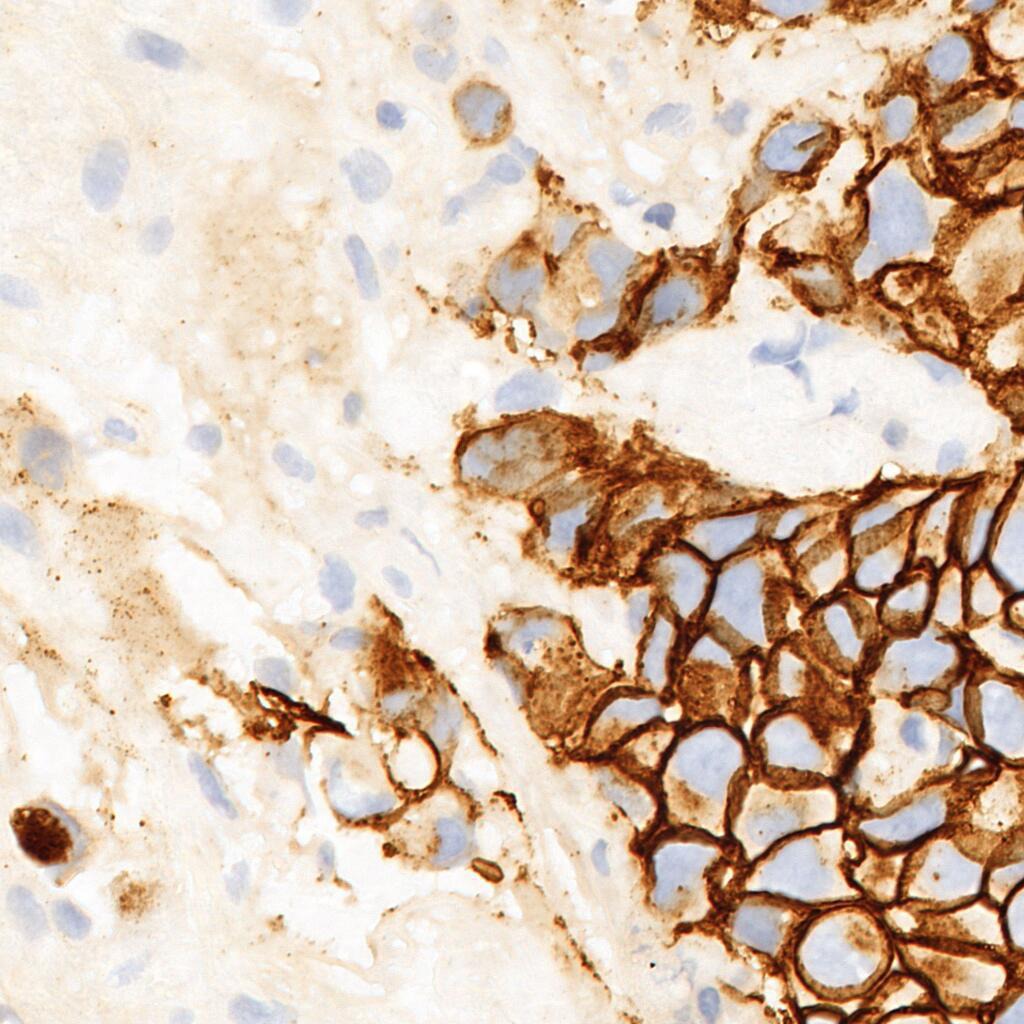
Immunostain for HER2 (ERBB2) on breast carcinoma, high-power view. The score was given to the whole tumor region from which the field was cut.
The region scores 3+, a score defined as intense, complete circumferential membrane staining in over 10% of tumor cells. The result is positive.